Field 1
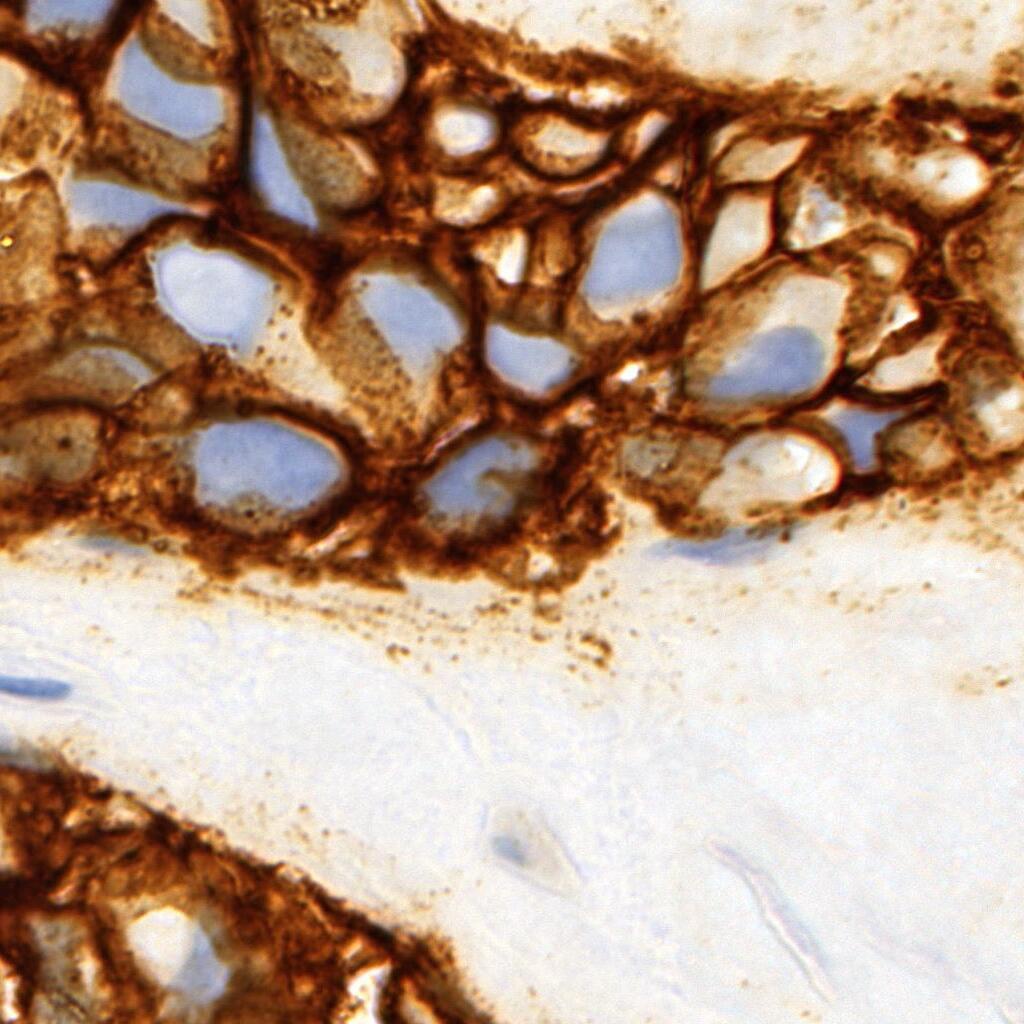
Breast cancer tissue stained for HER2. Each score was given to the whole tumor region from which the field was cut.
{"region_her2_score": "3+", "interpretation": "positive"}
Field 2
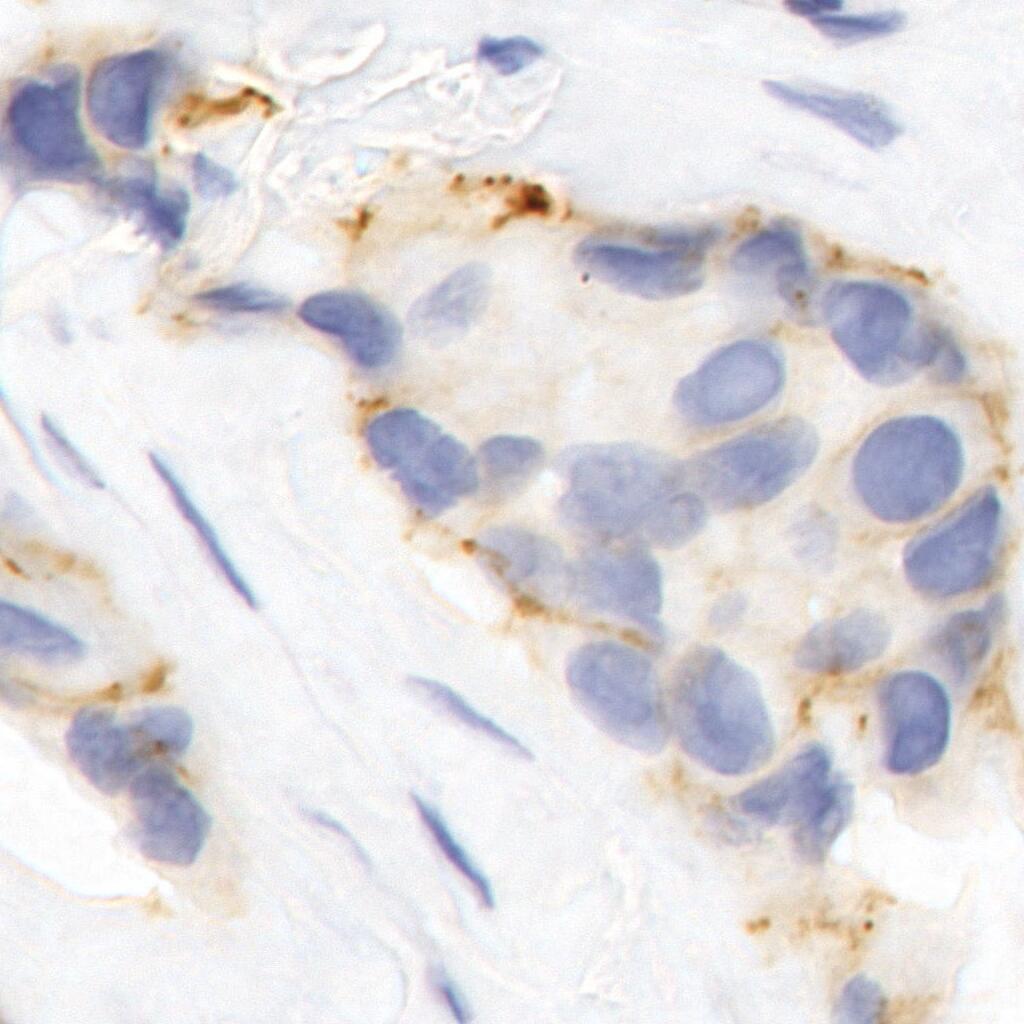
{"region_her2_ihc_score": "1+", "interpretation": "negative"}